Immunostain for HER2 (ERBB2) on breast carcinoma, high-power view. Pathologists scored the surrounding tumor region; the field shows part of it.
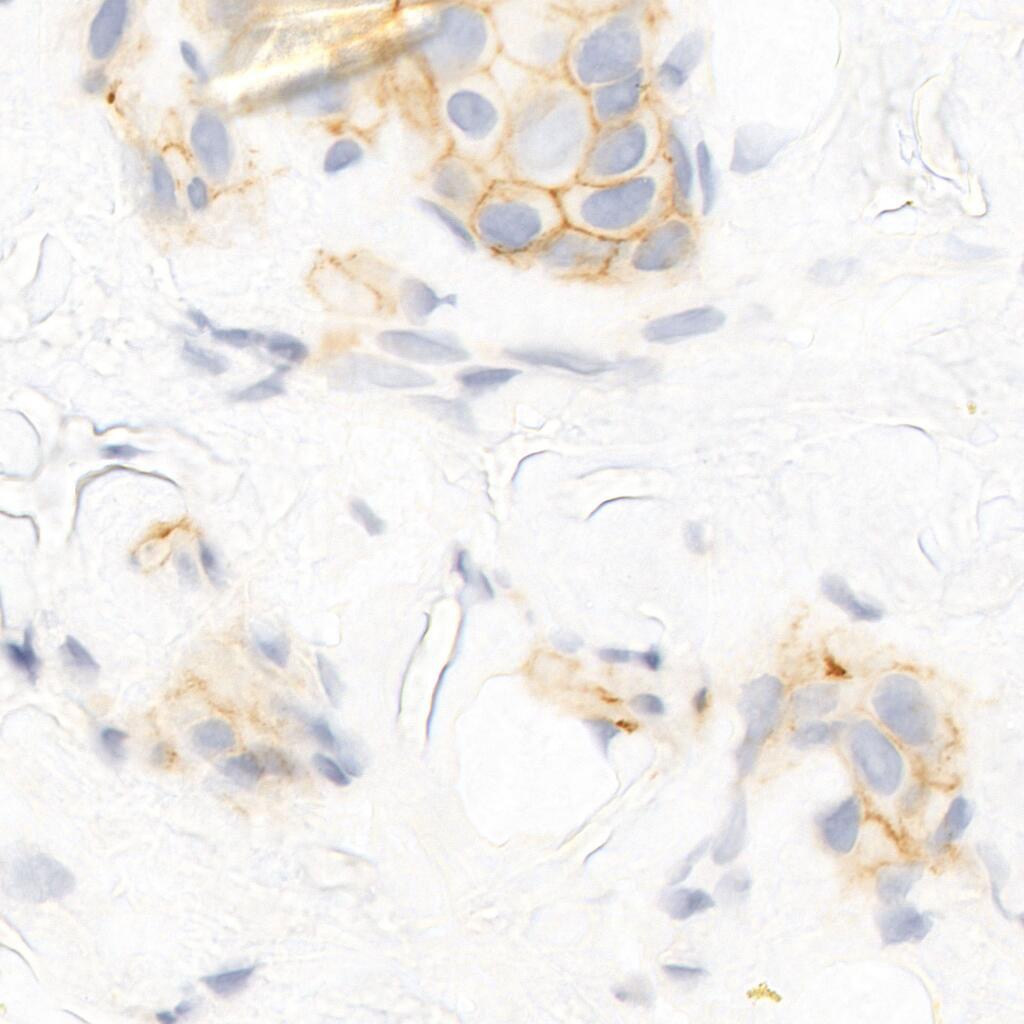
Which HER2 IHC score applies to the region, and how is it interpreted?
The region is negative for HER2 by immunohistochemistry (score 1+).